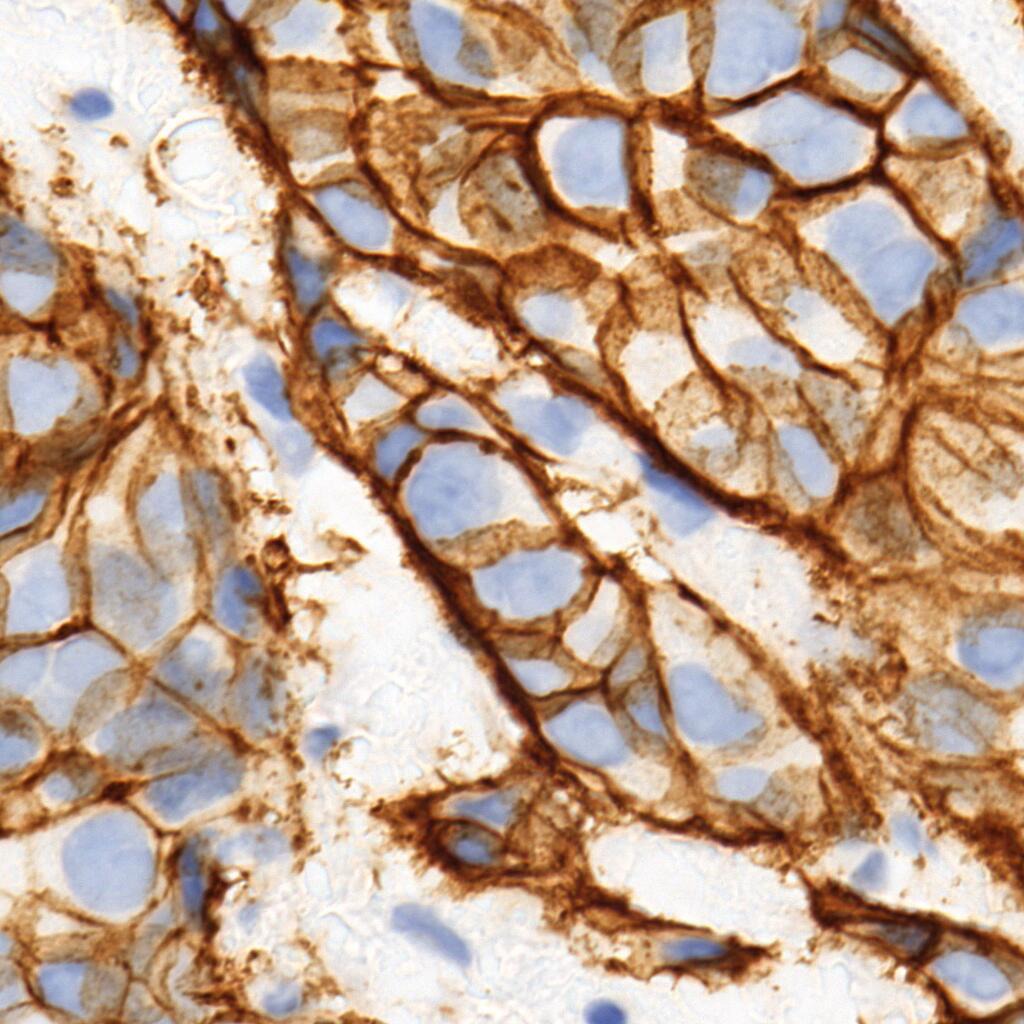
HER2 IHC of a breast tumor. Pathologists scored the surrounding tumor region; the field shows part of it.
HER2 score of the region: 3+ (positive).